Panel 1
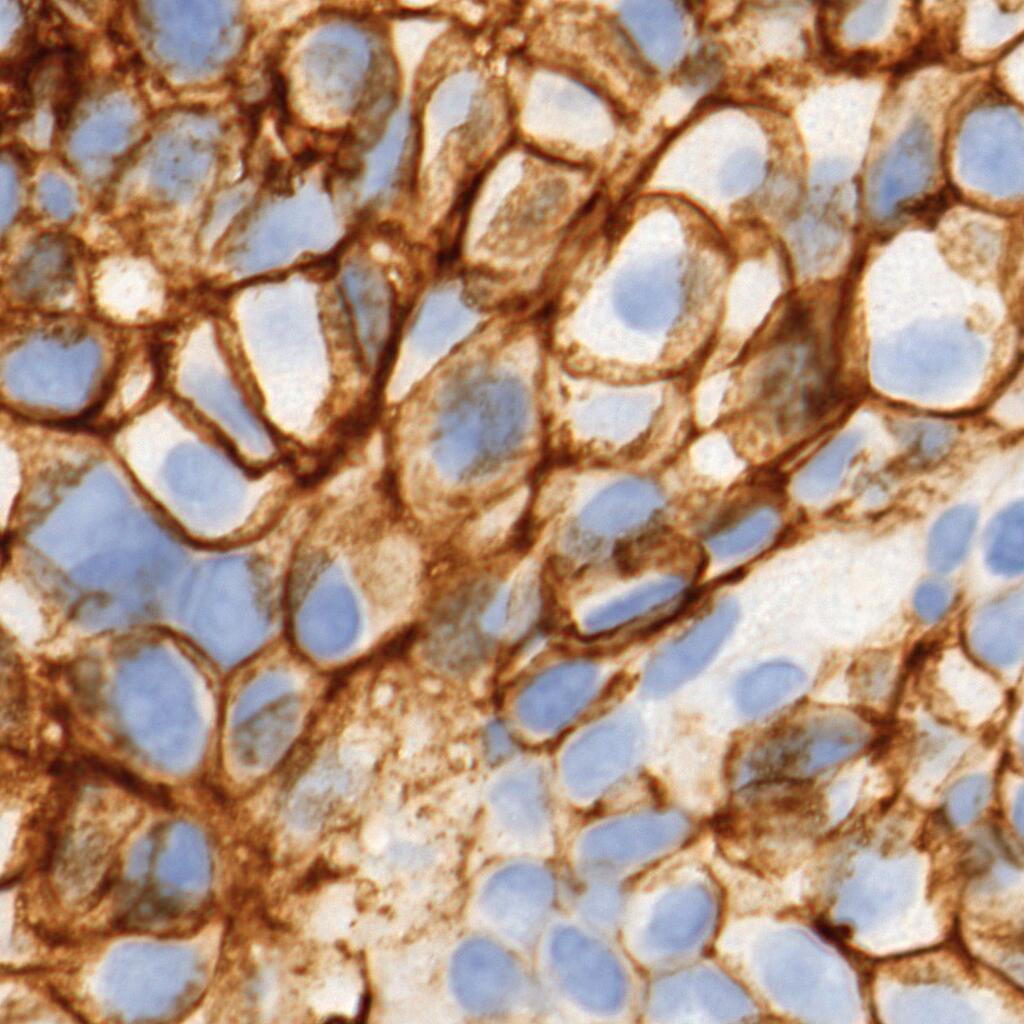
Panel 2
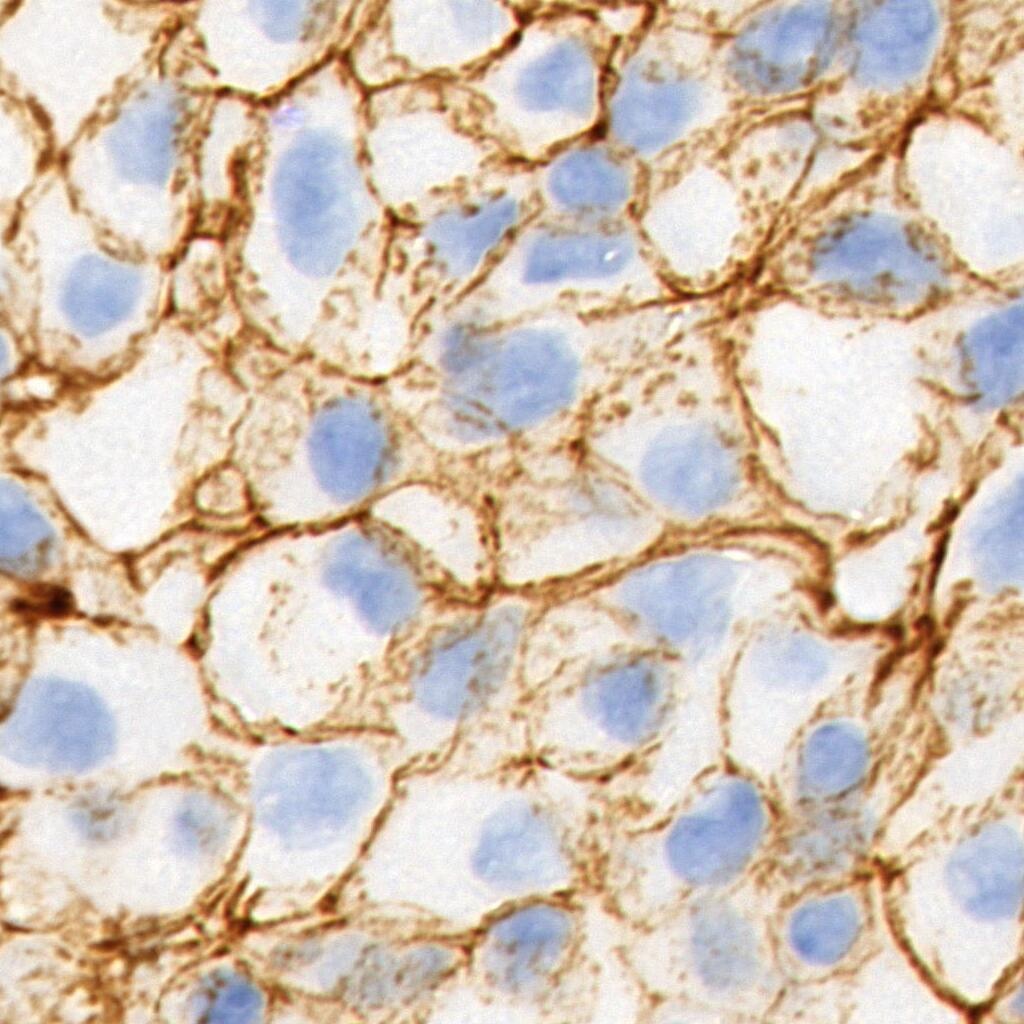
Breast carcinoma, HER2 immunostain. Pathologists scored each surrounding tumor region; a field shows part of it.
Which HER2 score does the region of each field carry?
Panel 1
IHC score of the tumor region: 3+, positive. This score means strong, complete circumferential membrane staining in more than 10% of tumor cells.
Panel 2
IHC score of the tumor region: 2+ (equivocal).